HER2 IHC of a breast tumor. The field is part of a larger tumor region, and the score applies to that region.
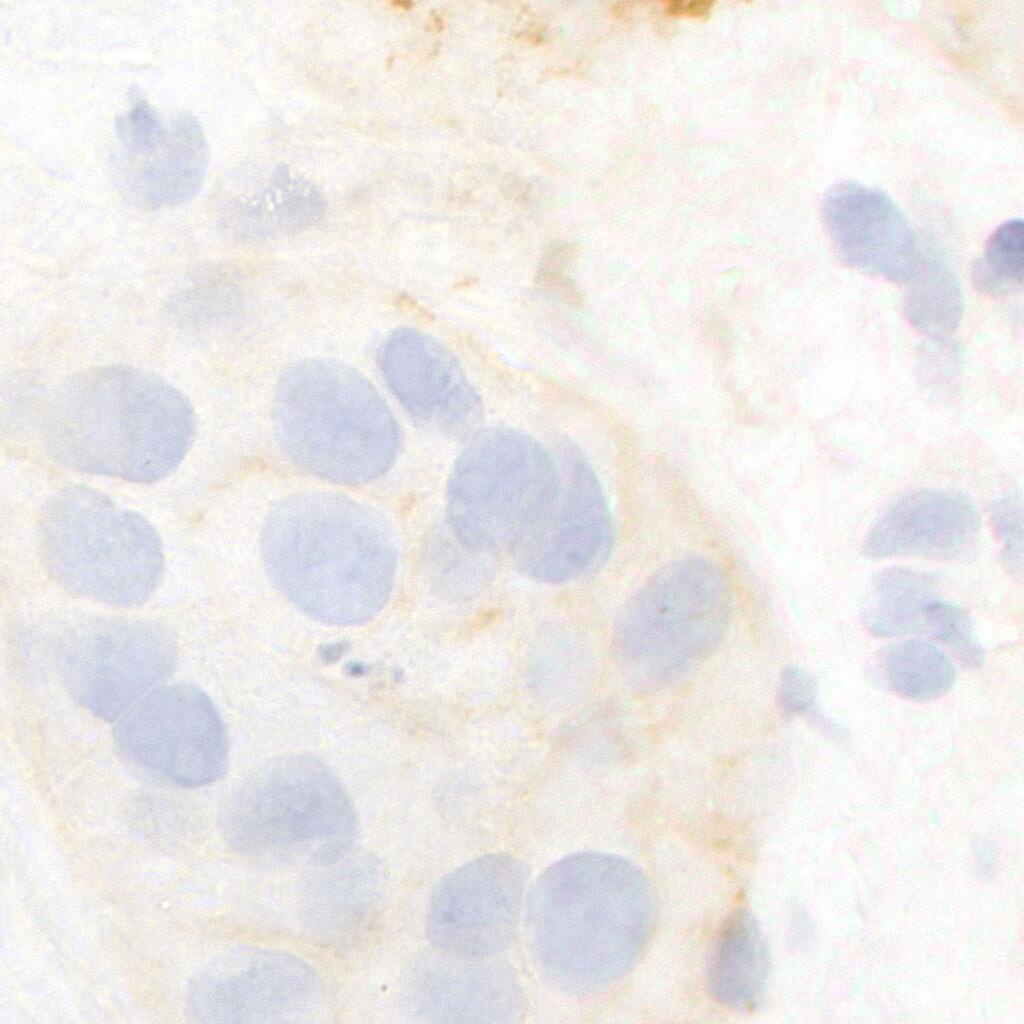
IHC score of the tumor region: 1+
Interpretation: negative